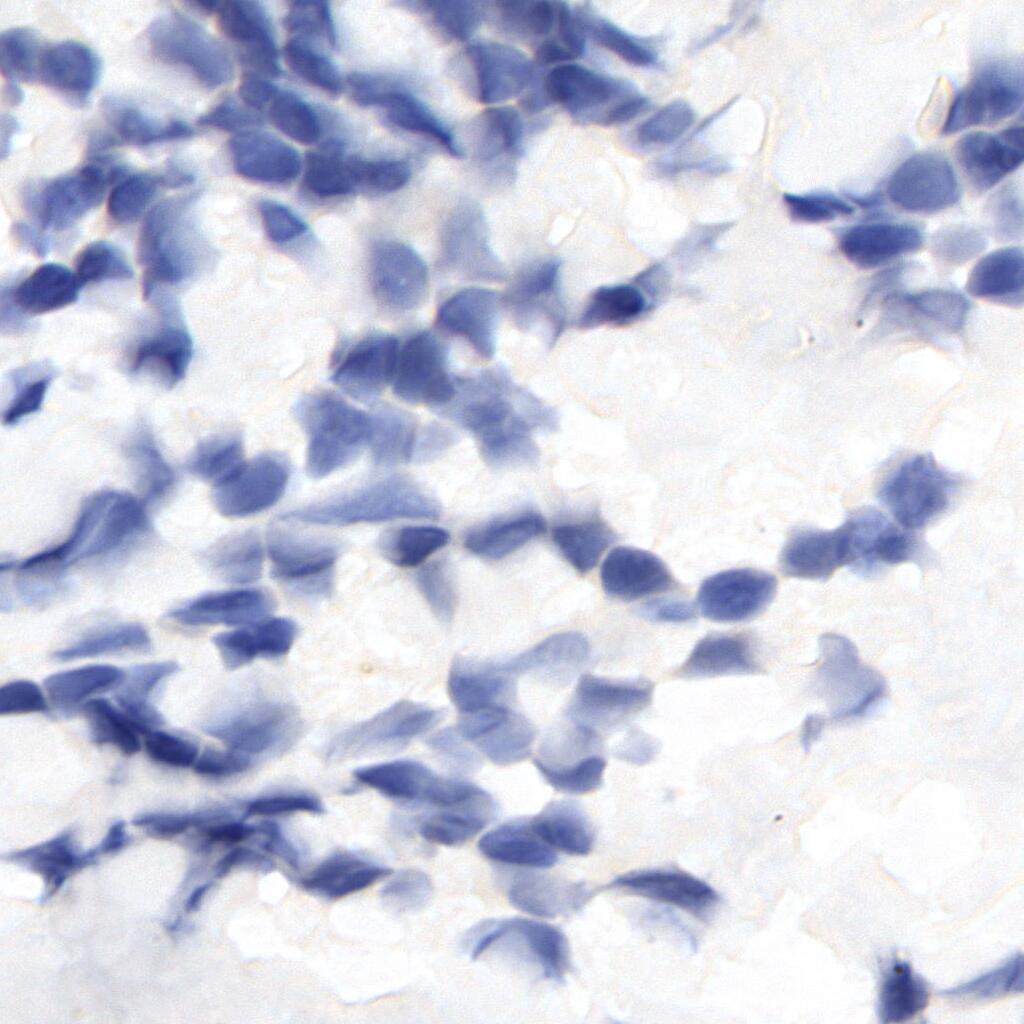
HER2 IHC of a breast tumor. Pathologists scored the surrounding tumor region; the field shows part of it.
Region's HER2 IHC score: 0
Interpretation: negative